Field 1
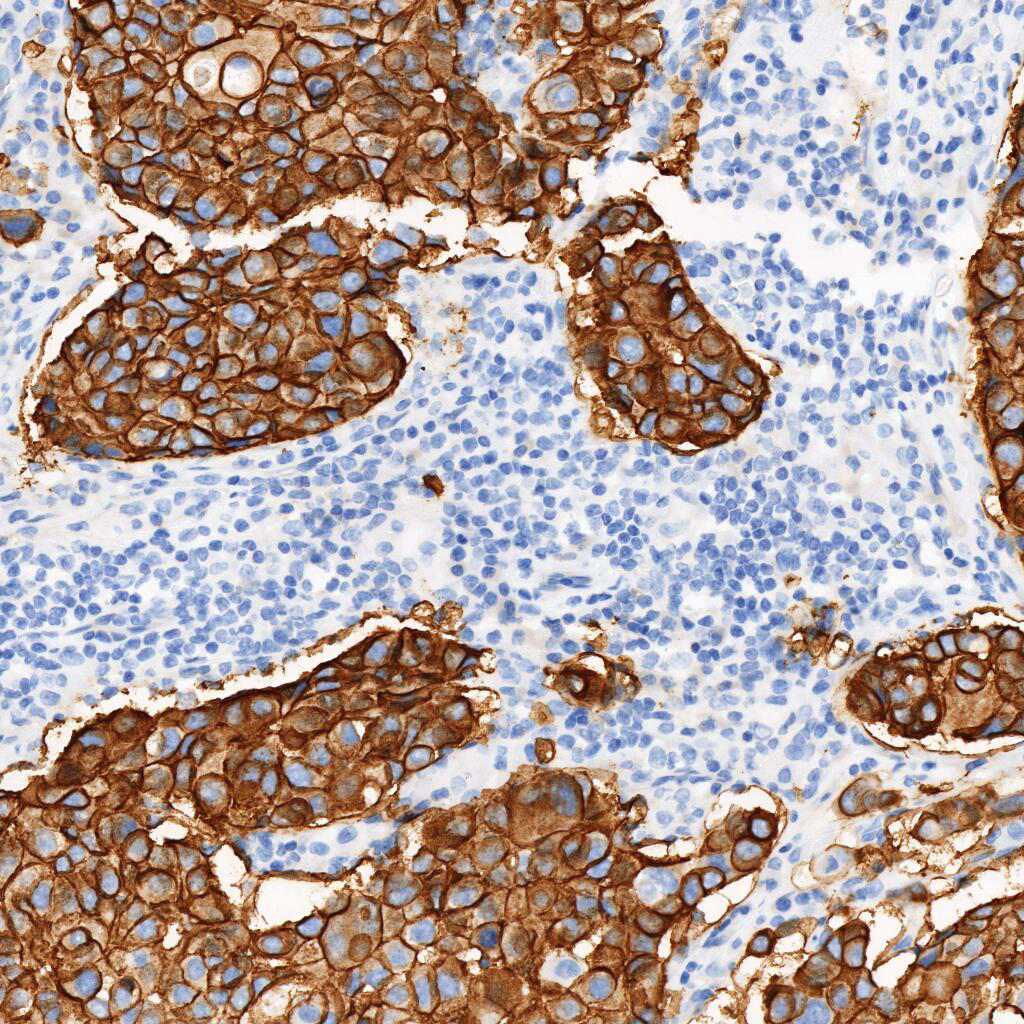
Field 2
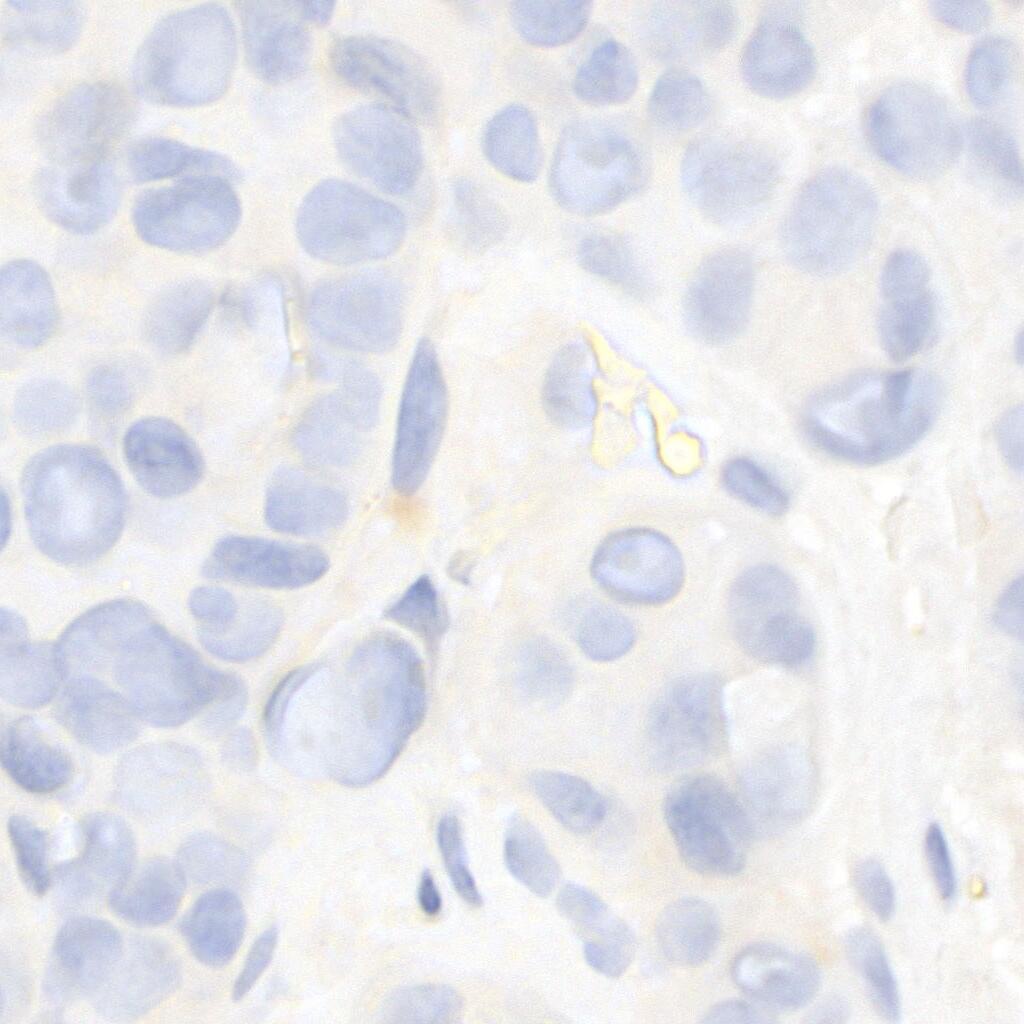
HER2 IHC of a breast tumor.
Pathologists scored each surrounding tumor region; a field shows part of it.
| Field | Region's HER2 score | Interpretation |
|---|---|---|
| 1 | 3+ | positive |
| 2 | 0 | negative |